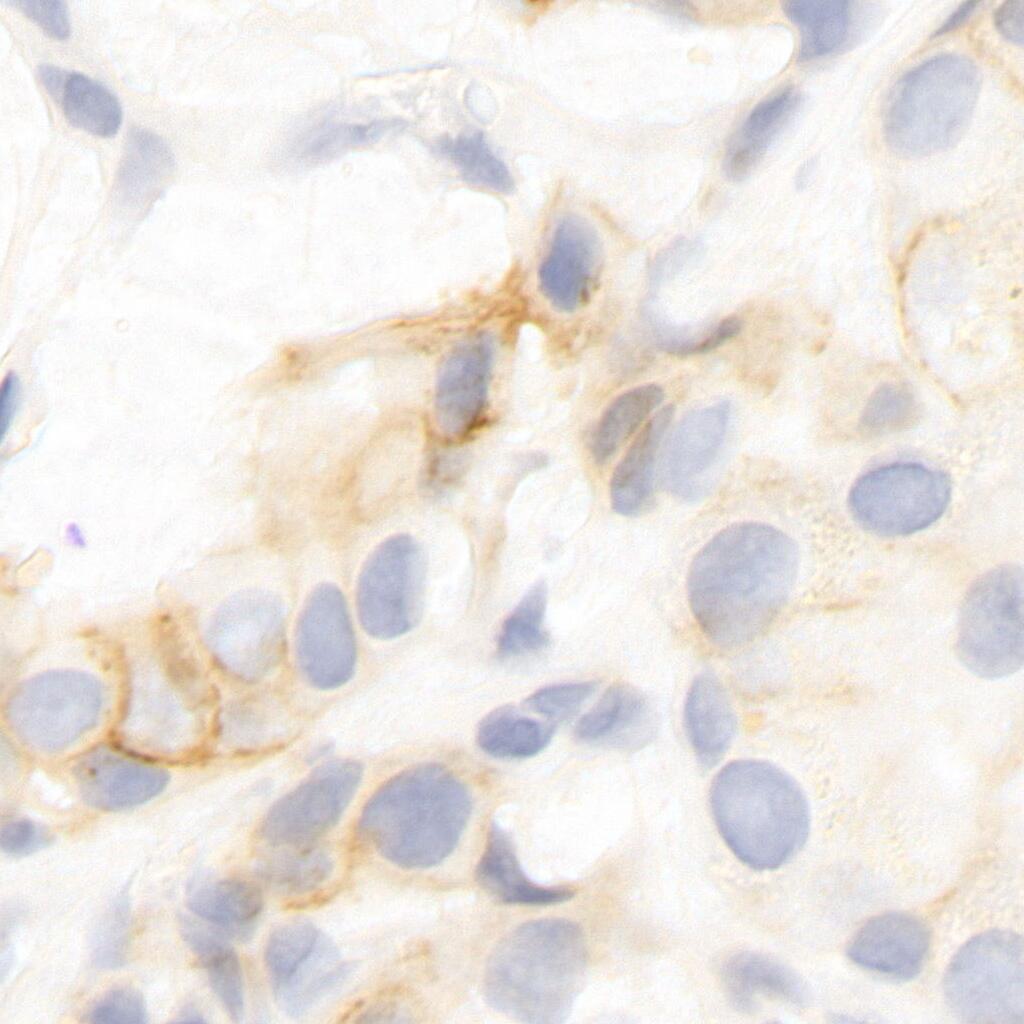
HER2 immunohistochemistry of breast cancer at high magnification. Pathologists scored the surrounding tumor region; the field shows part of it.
HER2 score of the region: 1+, negative. A patient's HER2 score is read over the whole tumor, not one field.